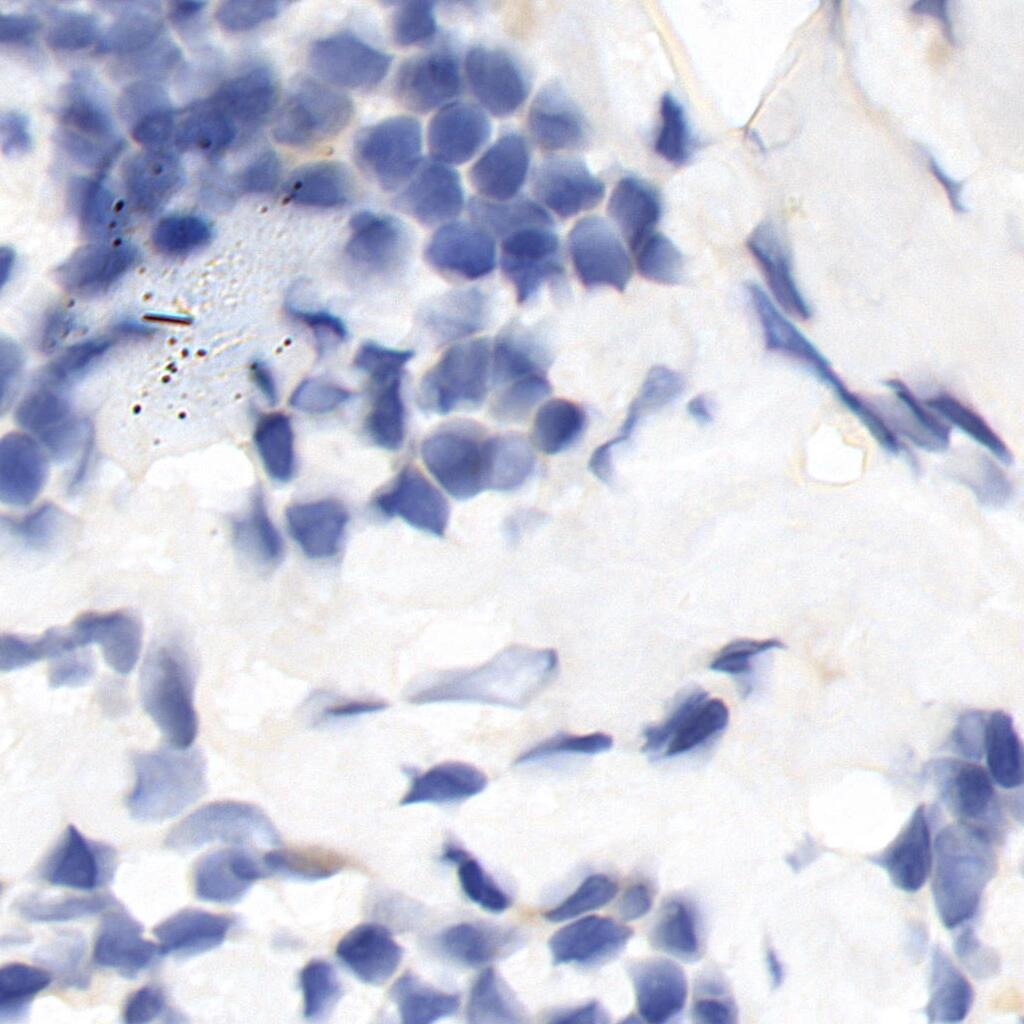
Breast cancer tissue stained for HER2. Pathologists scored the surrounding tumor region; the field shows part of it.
Region's HER2 IHC score: 0
Interpretation: negative